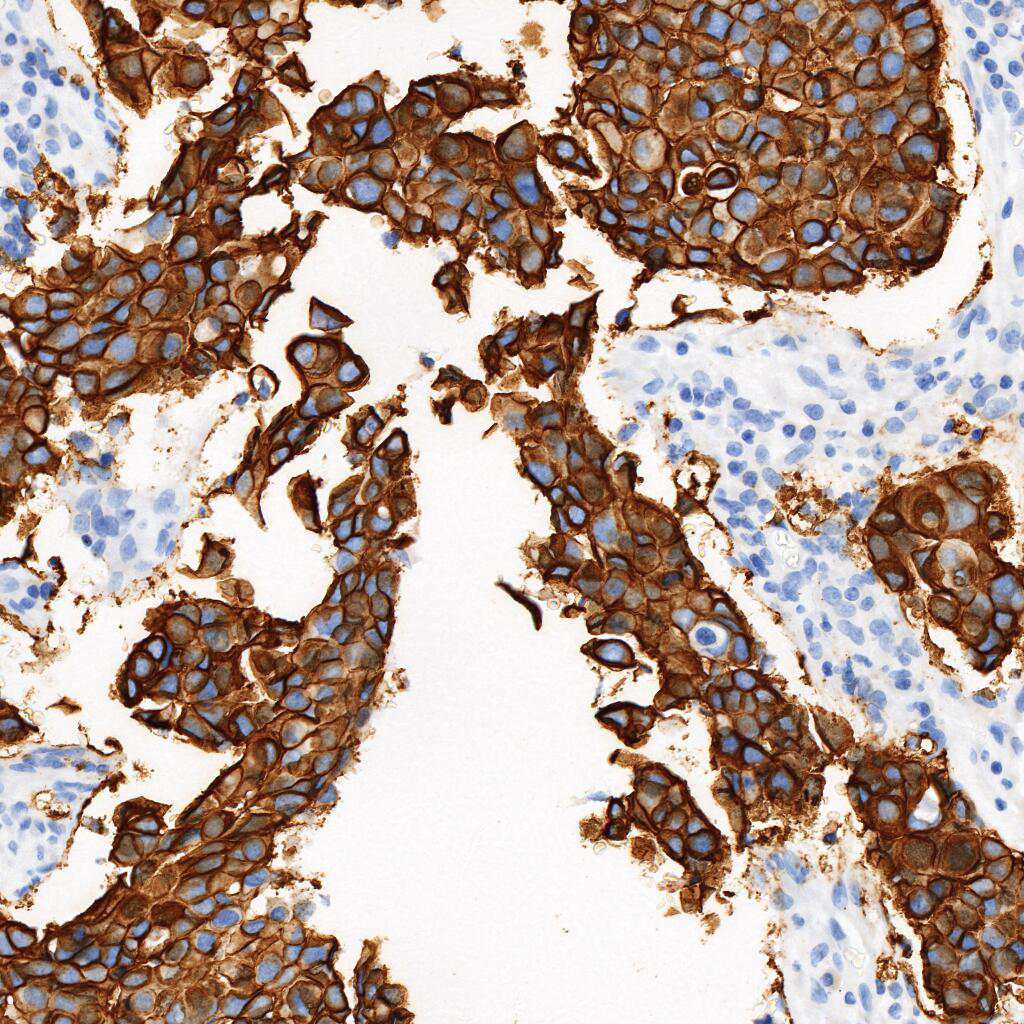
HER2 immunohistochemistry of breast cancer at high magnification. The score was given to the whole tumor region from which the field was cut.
The region is positive for HER2 by immunohistochemistry (score 3+). A patient's HER2 score is read over the whole tumor, not one field.